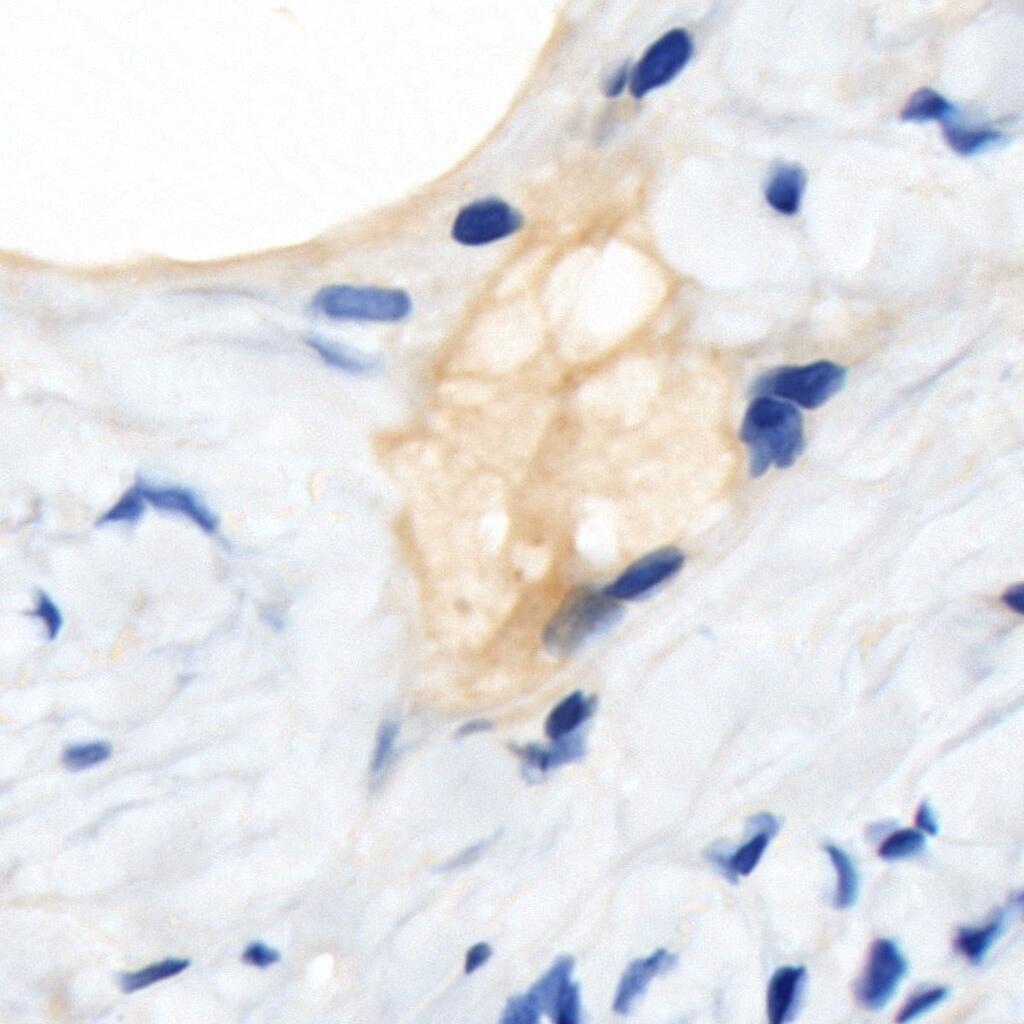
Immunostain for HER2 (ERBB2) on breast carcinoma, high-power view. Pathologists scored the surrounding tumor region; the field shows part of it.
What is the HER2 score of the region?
Region's HER2 IHC score: 0 (negative).